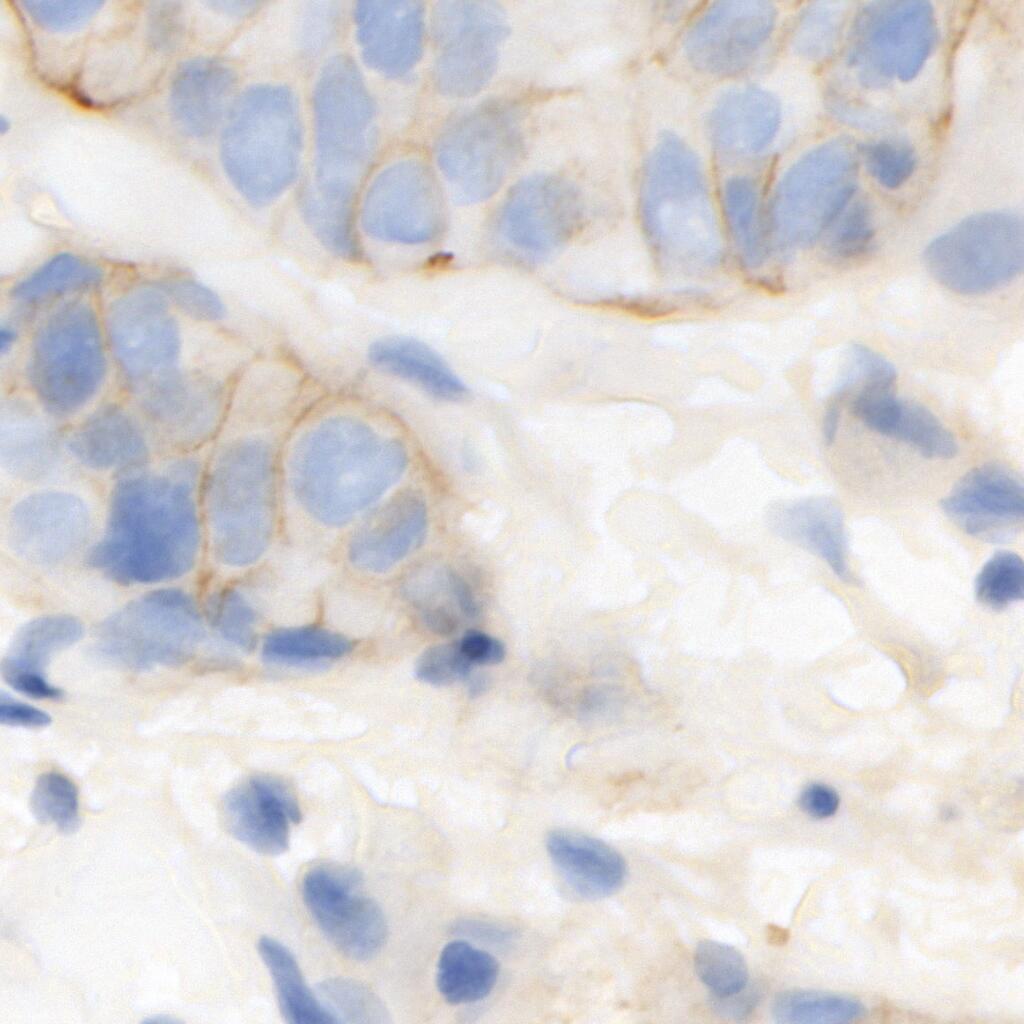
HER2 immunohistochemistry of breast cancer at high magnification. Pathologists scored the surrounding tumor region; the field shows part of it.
{"region_her2_score": "1+", "interpretation": "negative"}